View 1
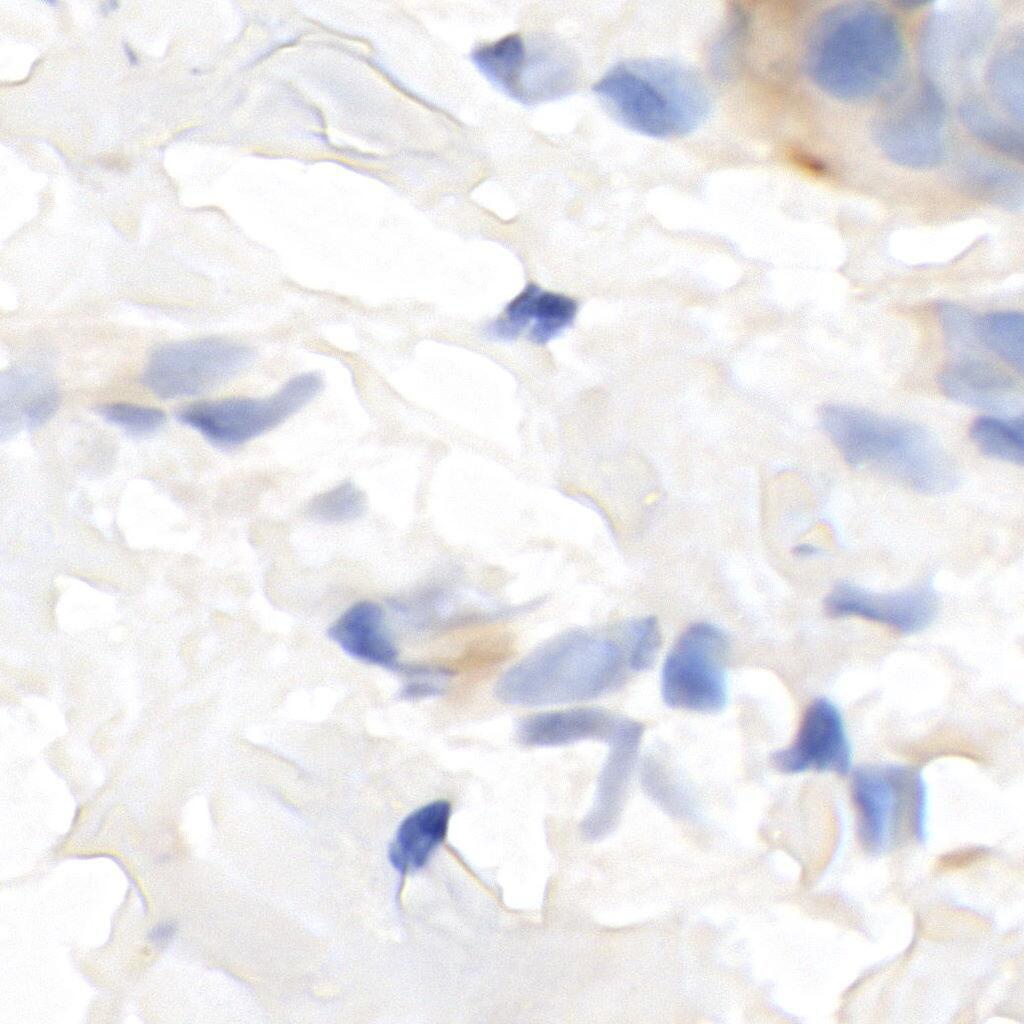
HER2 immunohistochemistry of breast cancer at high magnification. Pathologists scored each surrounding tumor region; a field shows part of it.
Region's HER2 IHC score: 1+, negative.
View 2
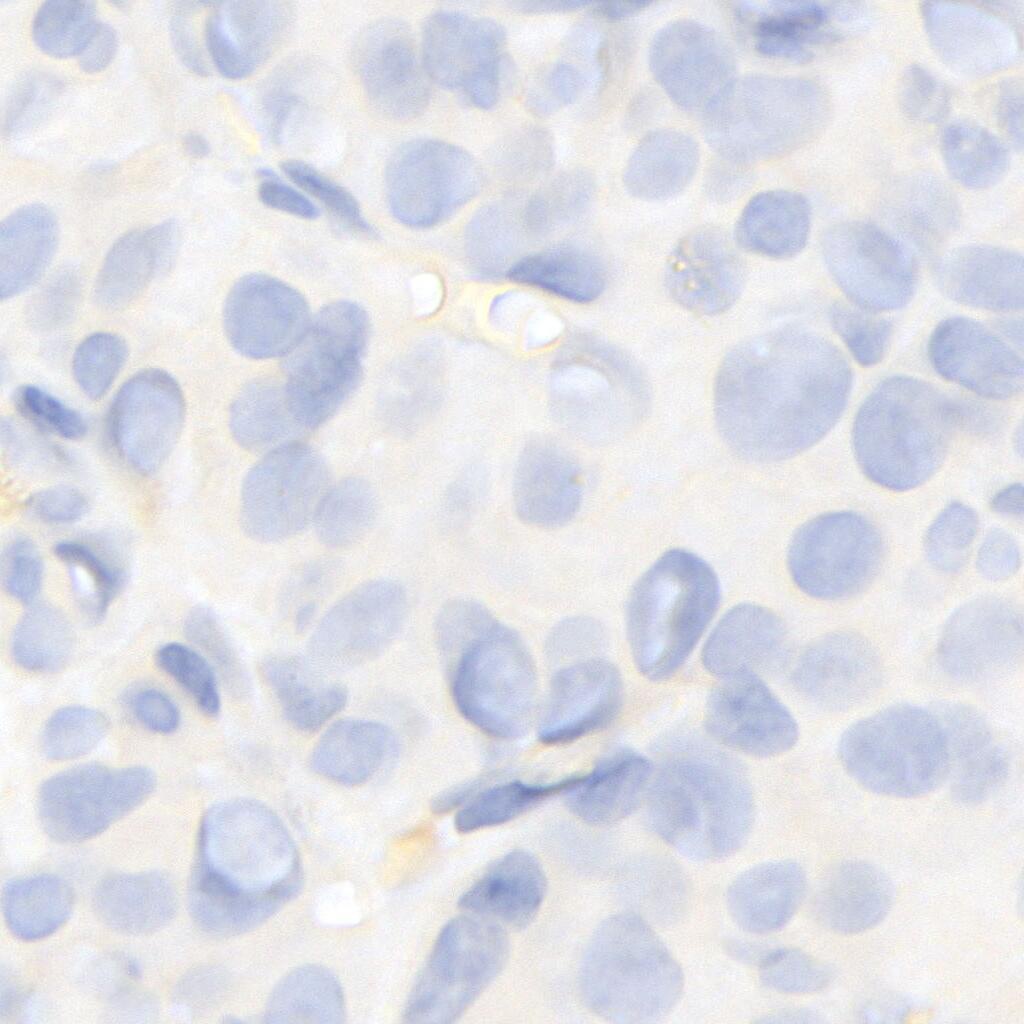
The region scores 0, which is negative.